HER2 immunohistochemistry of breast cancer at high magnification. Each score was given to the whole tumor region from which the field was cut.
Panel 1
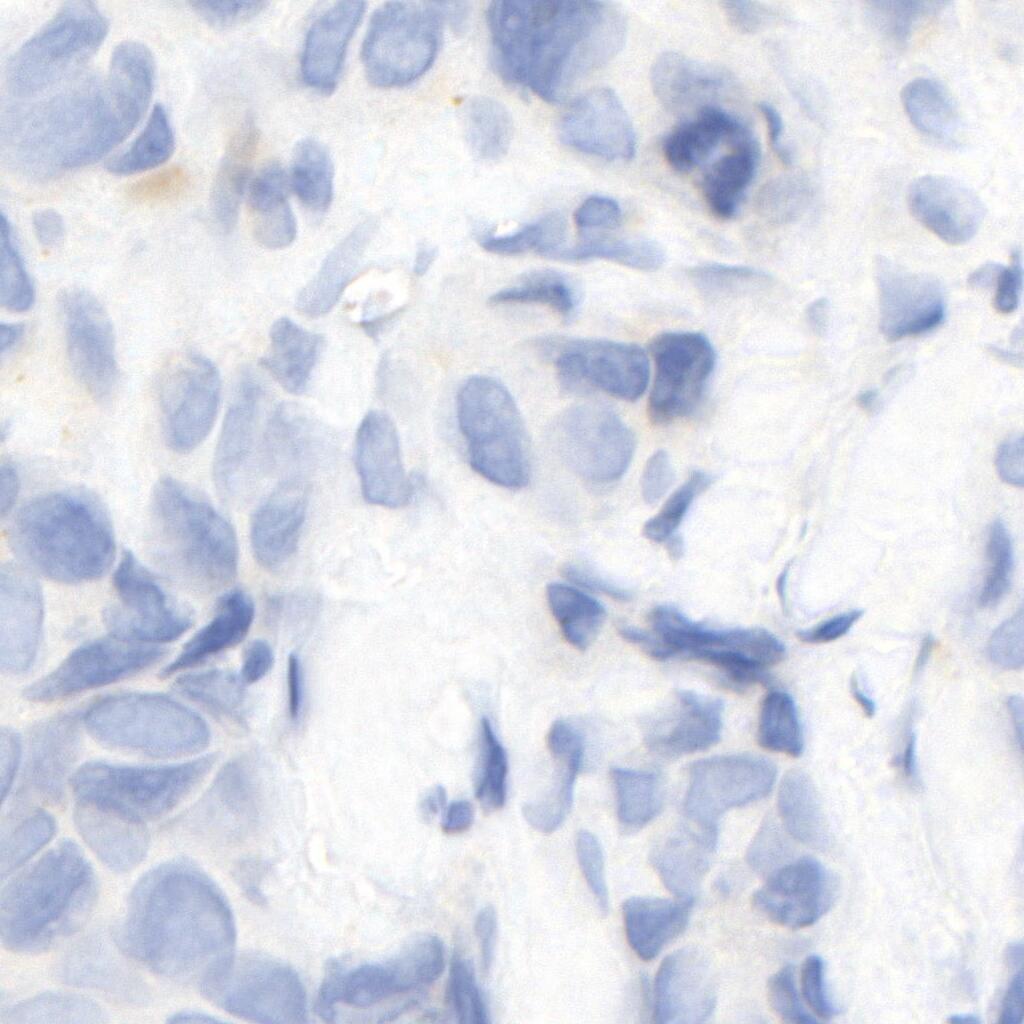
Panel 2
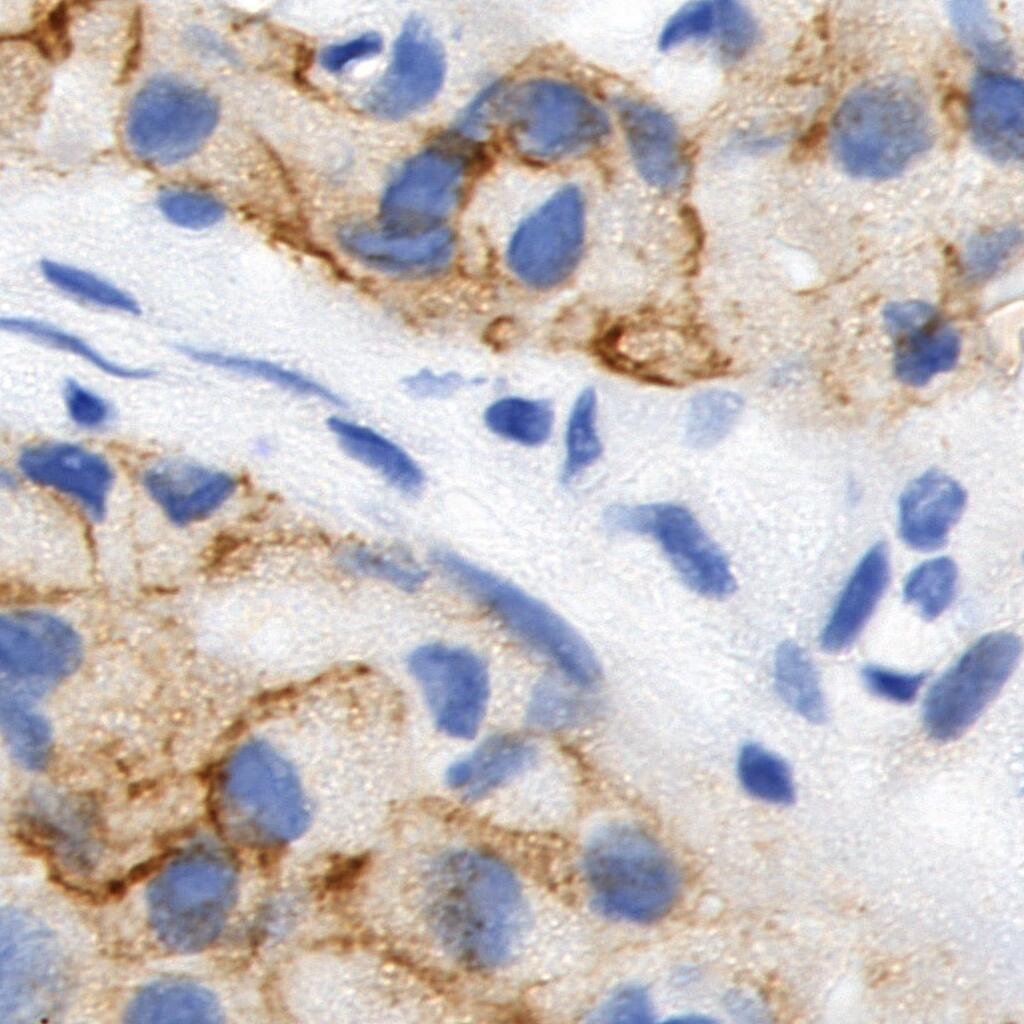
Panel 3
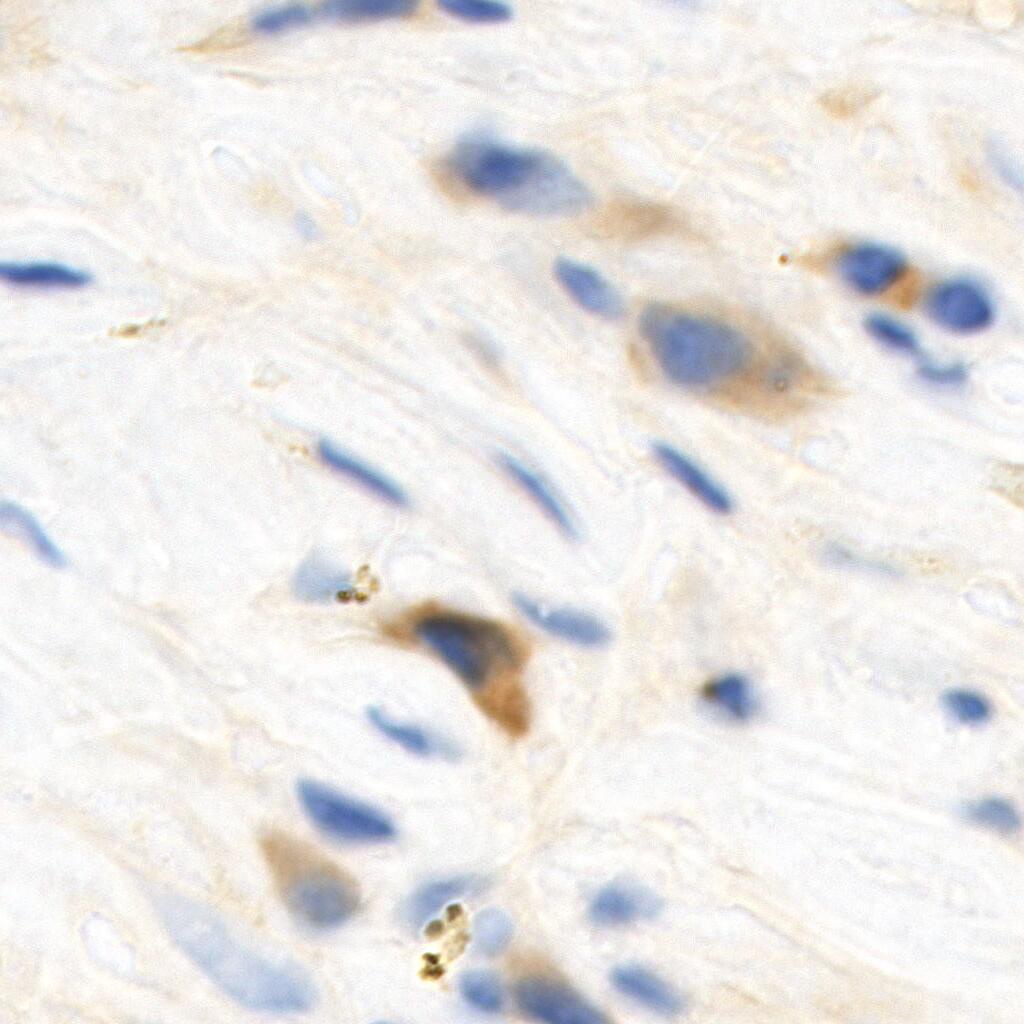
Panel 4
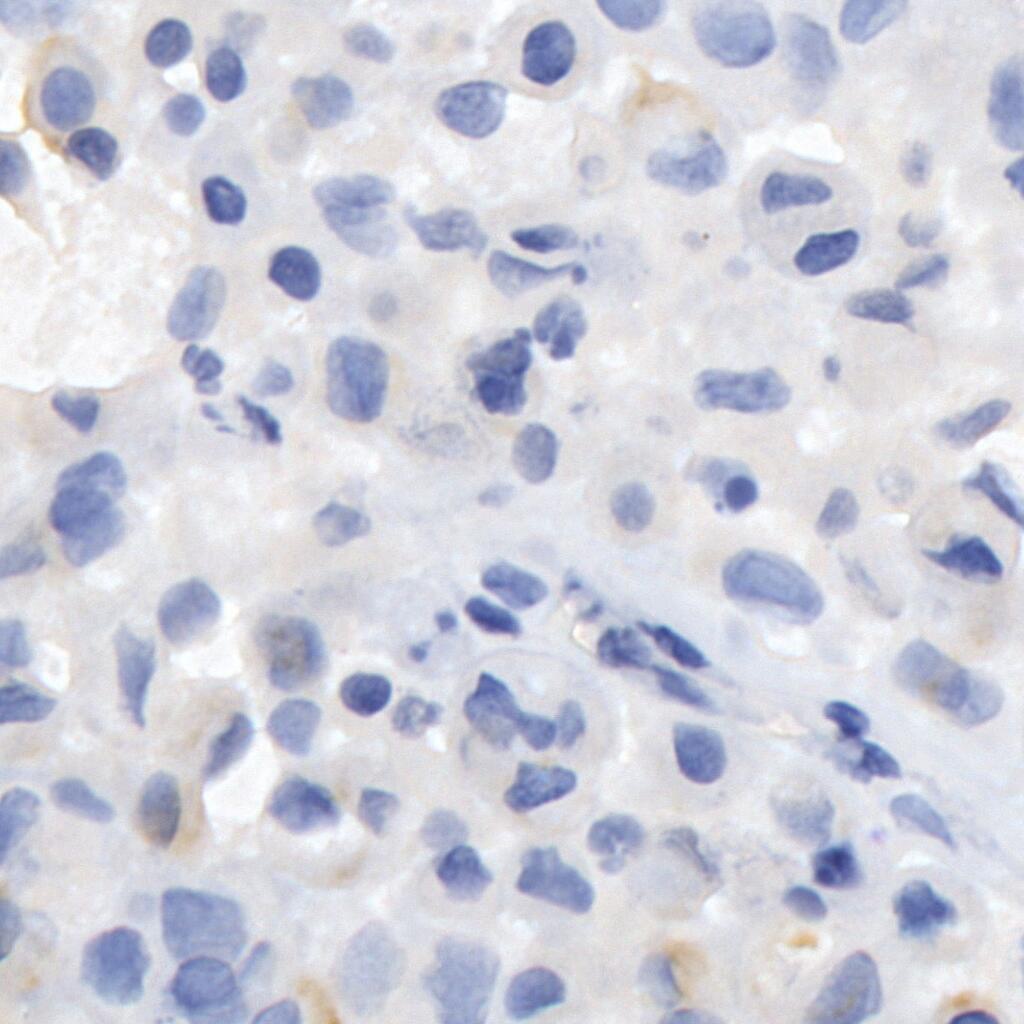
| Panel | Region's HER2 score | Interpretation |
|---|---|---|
| 1 | 0 | negative |
| 2 | 2+ | equivocal |
| 3 | 0 | negative |
| 4 | 0 | negative |